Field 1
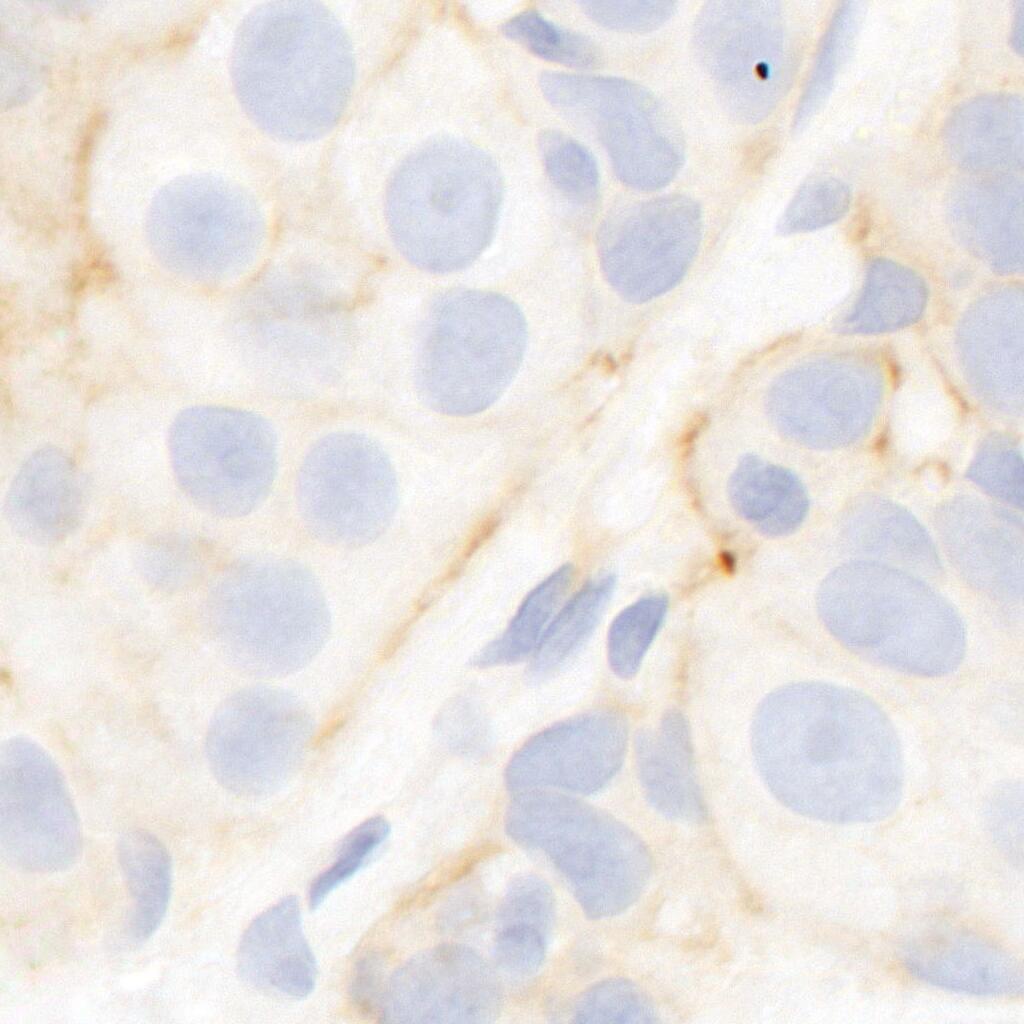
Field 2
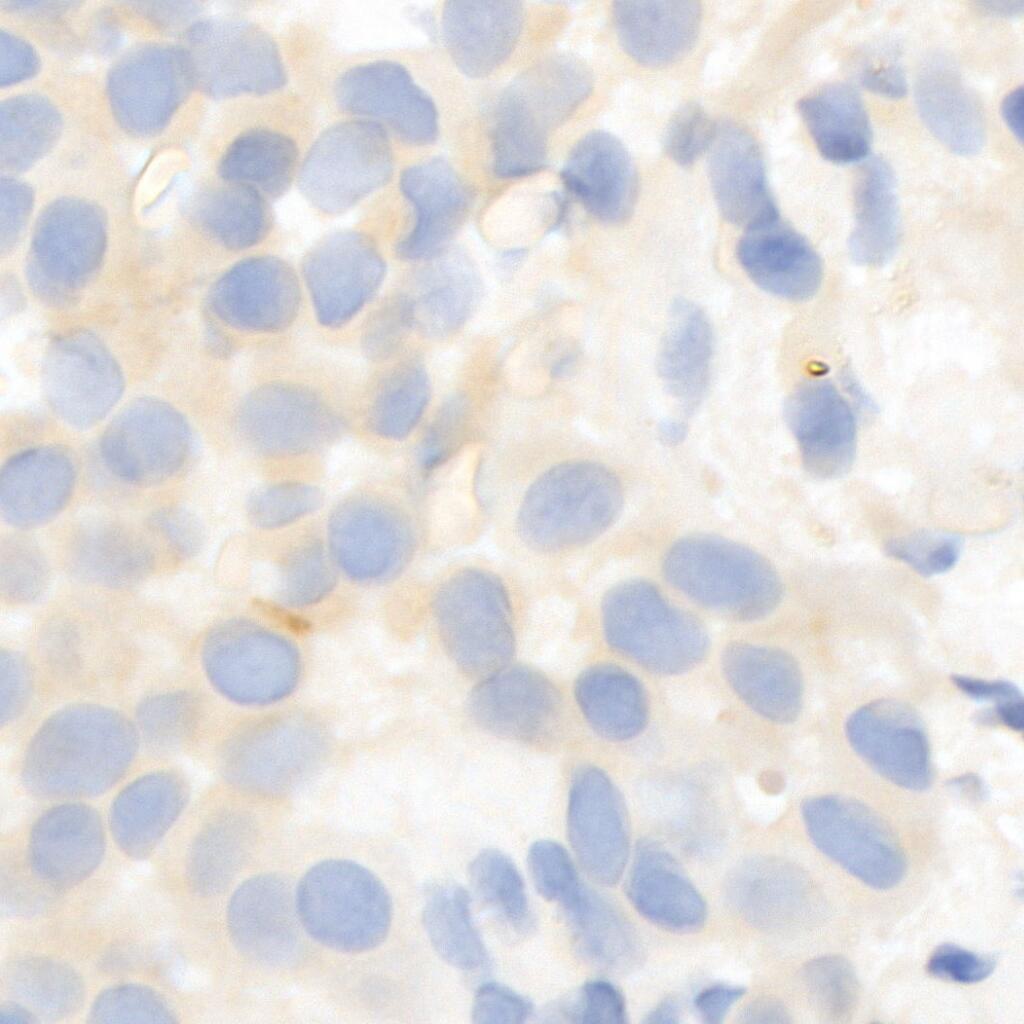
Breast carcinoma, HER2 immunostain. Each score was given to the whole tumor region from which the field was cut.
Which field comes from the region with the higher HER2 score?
The region of Field 1 (1+) scores higher than the region of Field 2 (0).
Field 1: negative.
Field 2: negative.